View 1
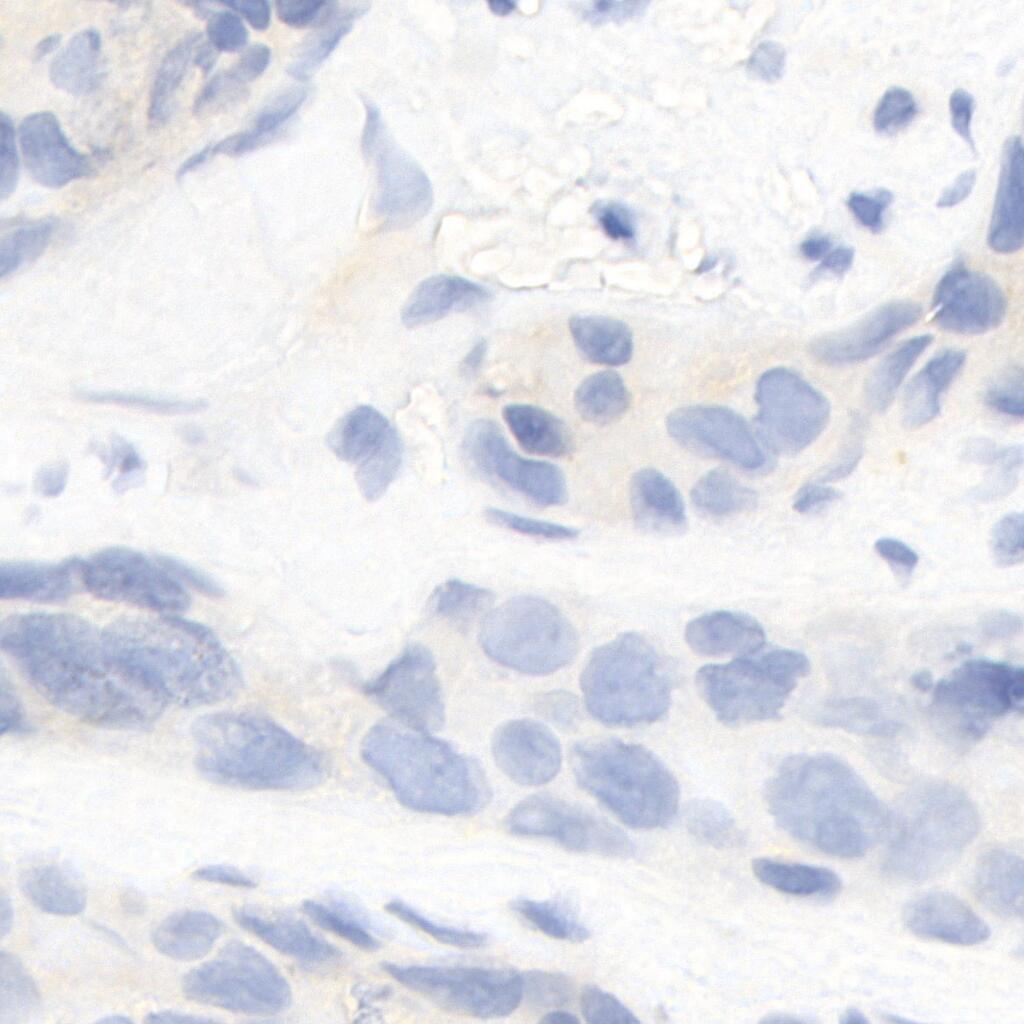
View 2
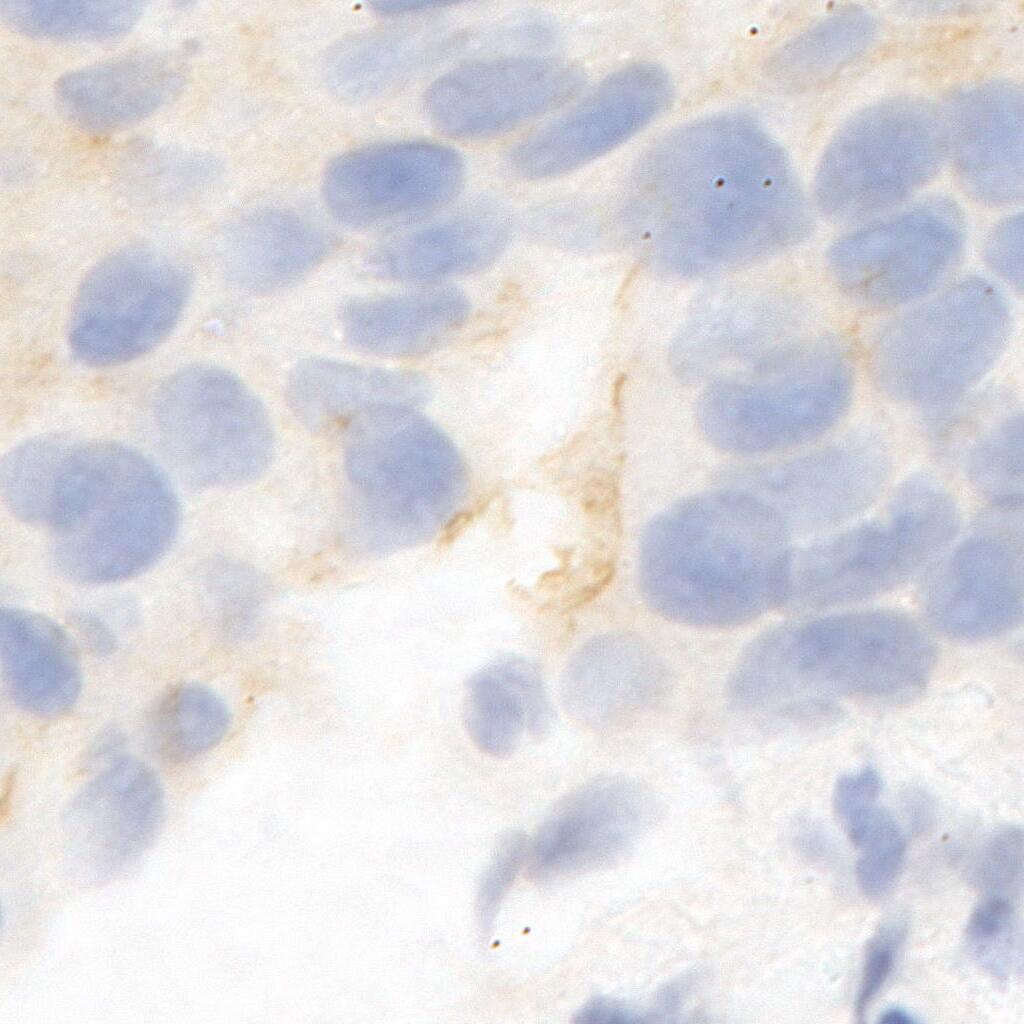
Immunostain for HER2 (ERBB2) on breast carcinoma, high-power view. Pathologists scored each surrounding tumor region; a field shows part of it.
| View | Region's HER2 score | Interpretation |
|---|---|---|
| 1 | 0 | negative |
| 2 | 0 | negative |